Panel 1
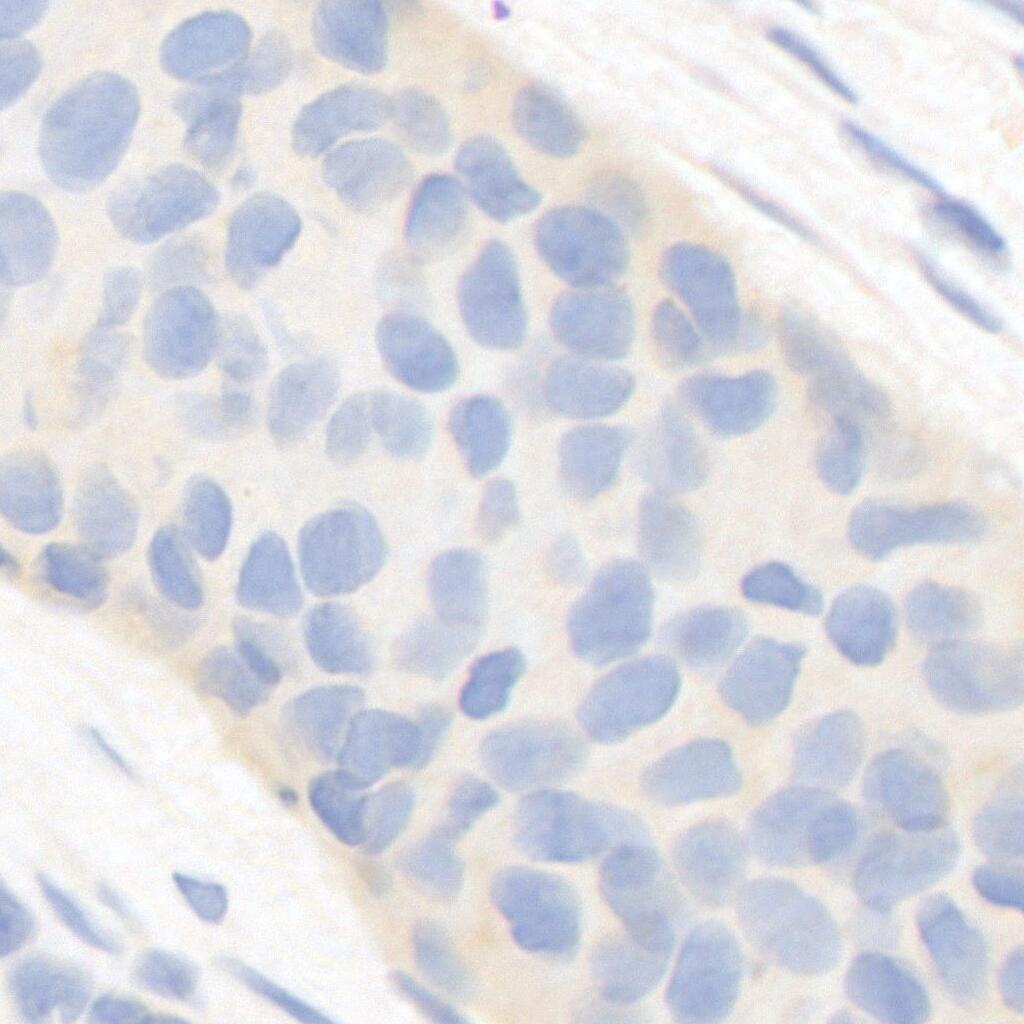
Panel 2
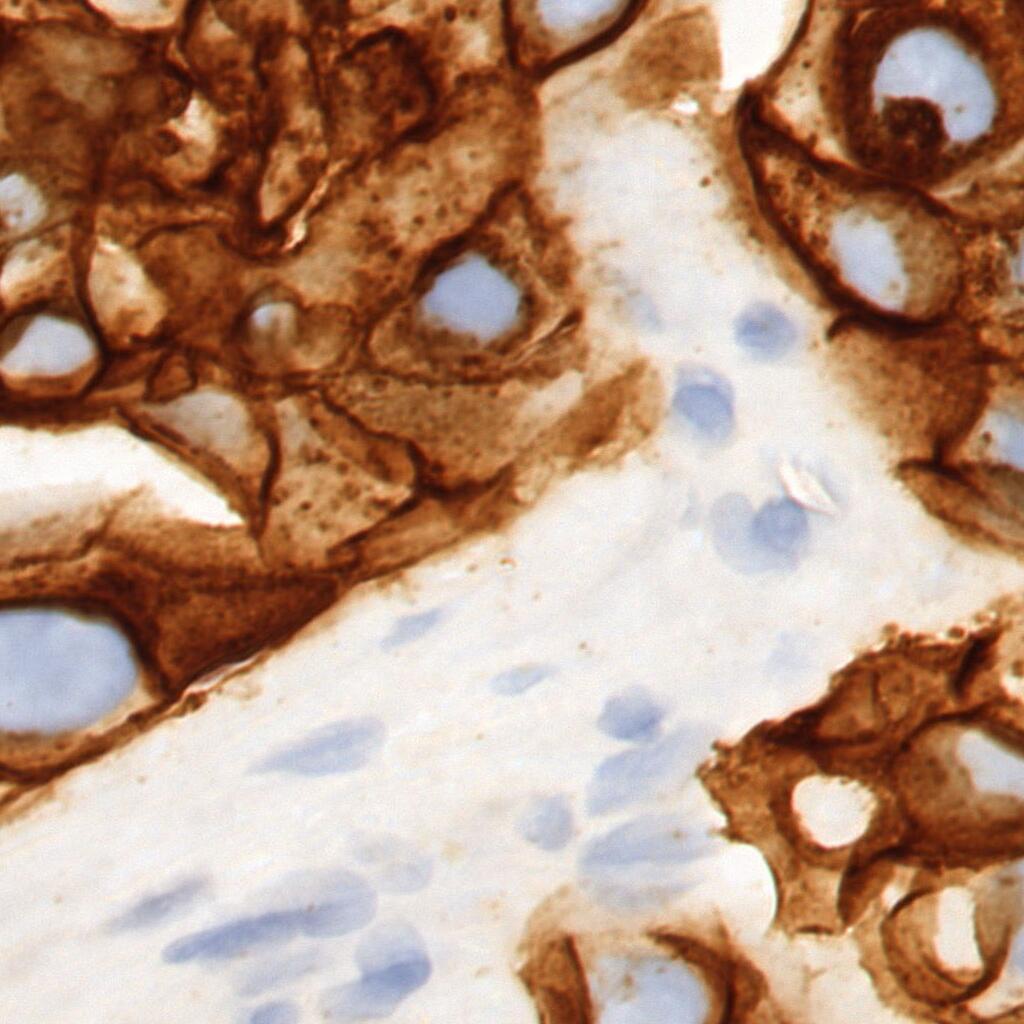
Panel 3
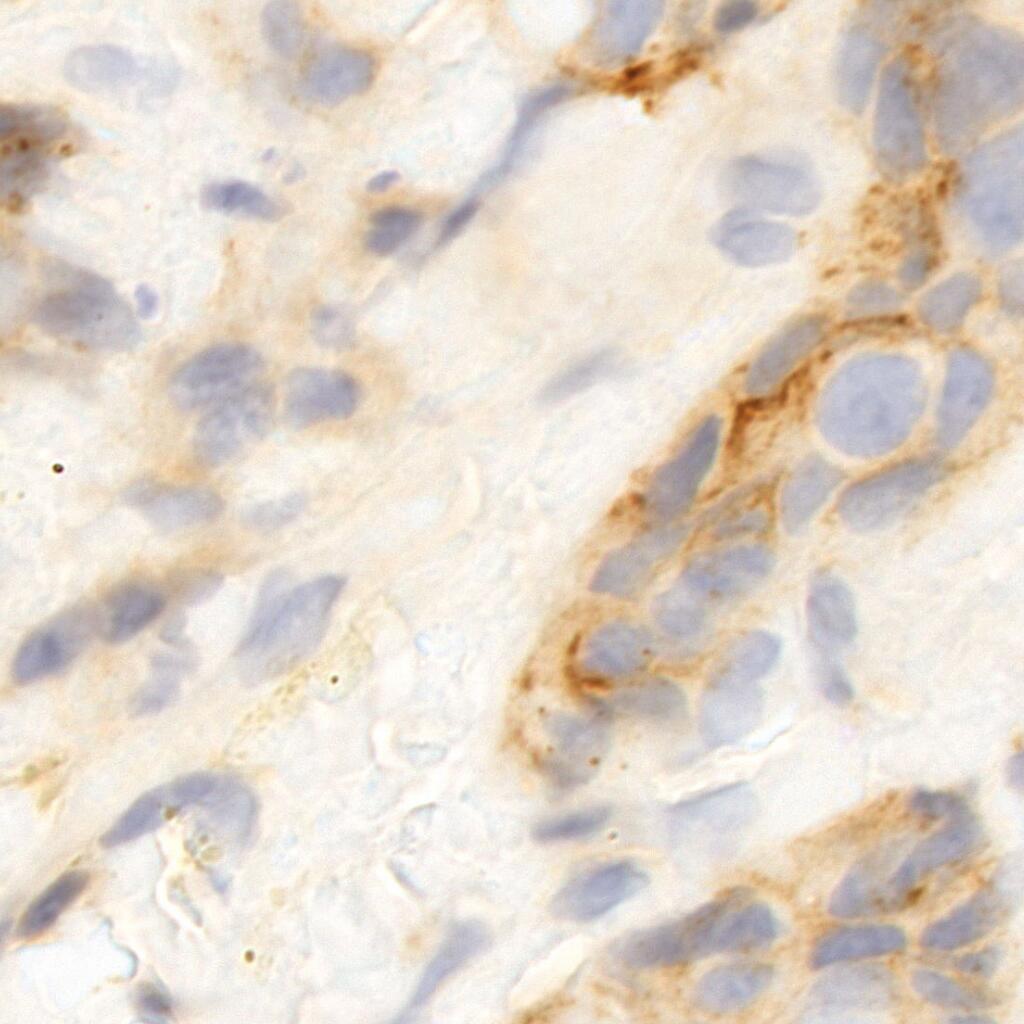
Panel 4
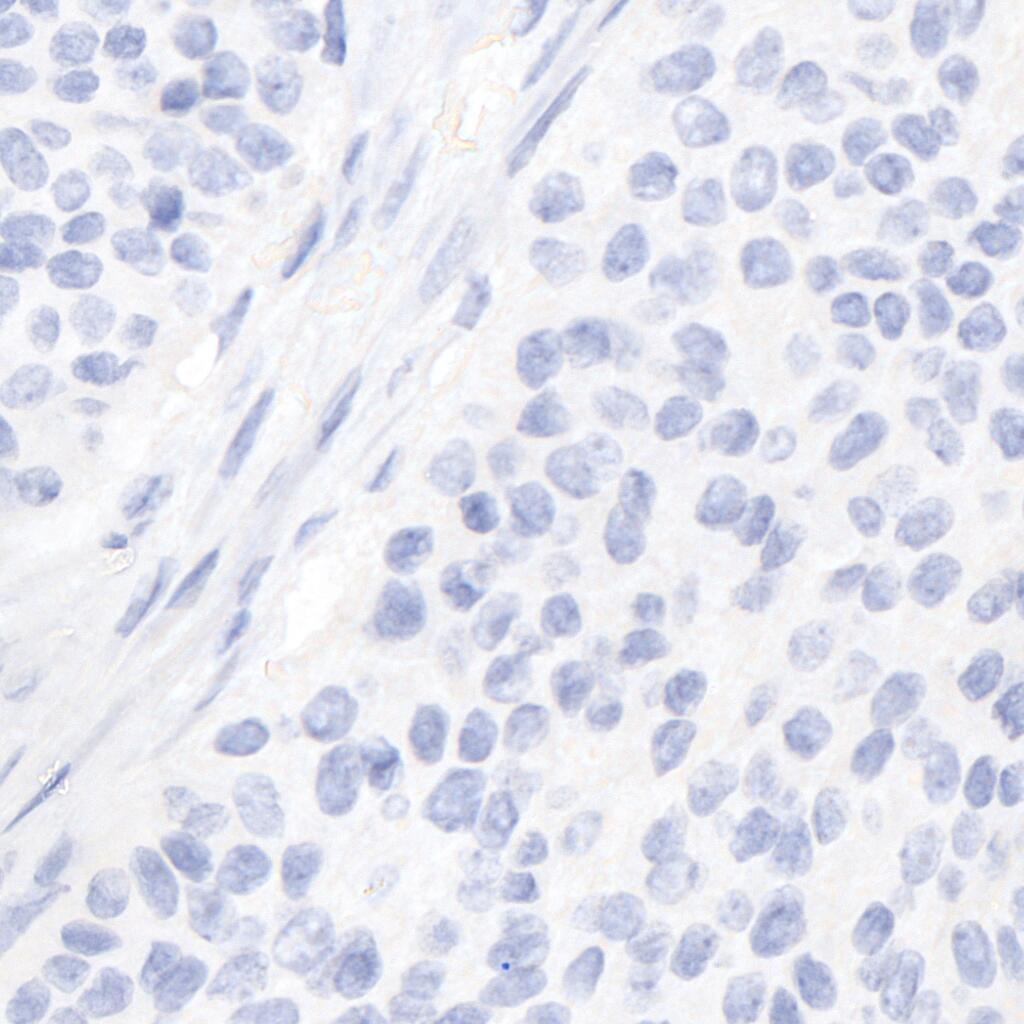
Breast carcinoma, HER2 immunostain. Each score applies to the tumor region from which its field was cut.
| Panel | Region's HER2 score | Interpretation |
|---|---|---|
| 1 | 0 | negative |
| 2 | 3+ | positive |
| 3 | 1+ | negative |
| 4 | 0 | negative |